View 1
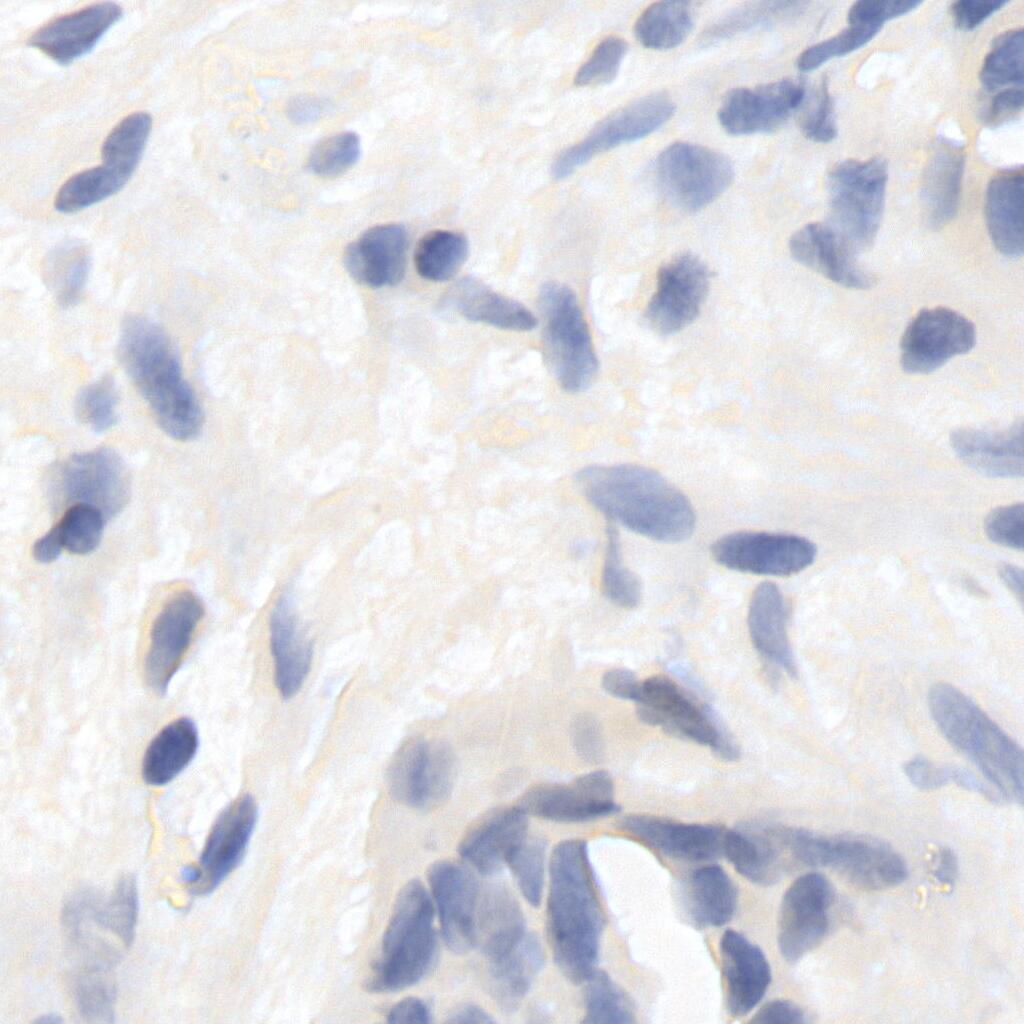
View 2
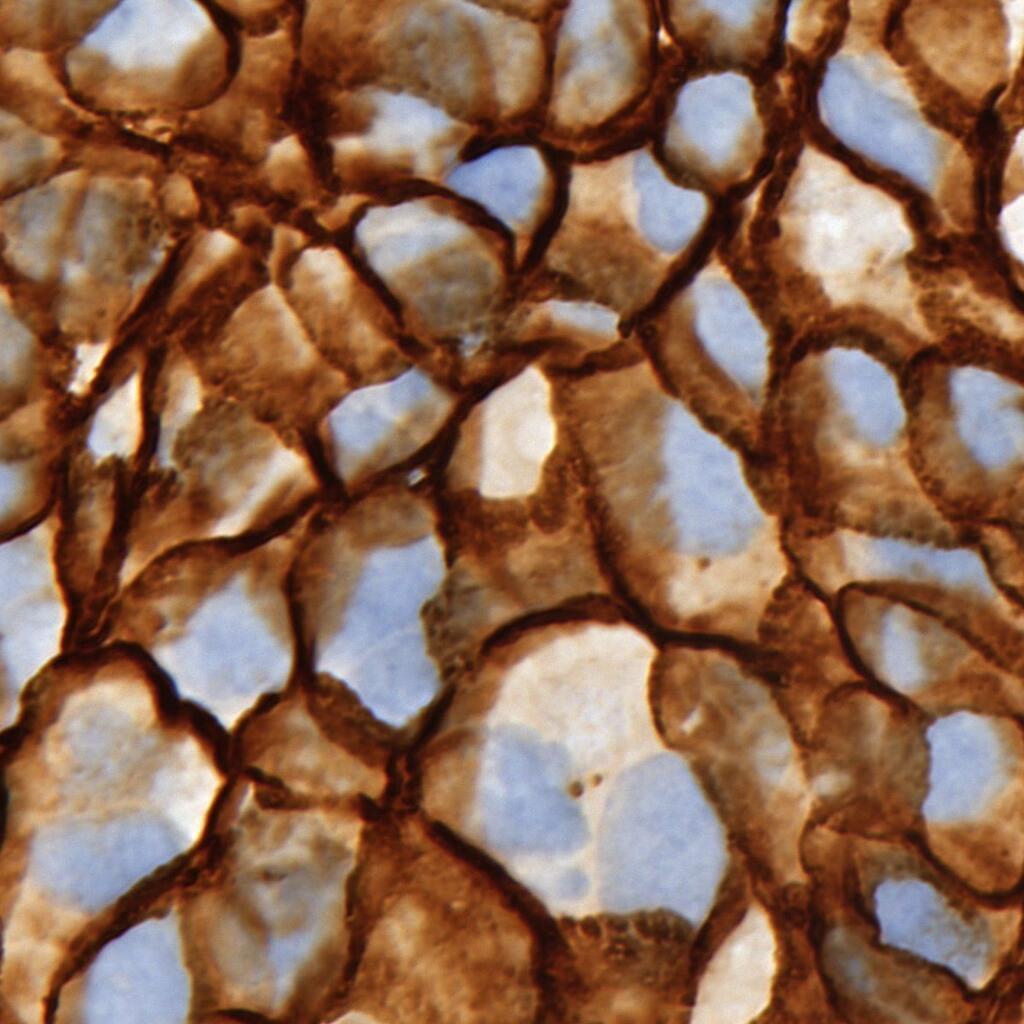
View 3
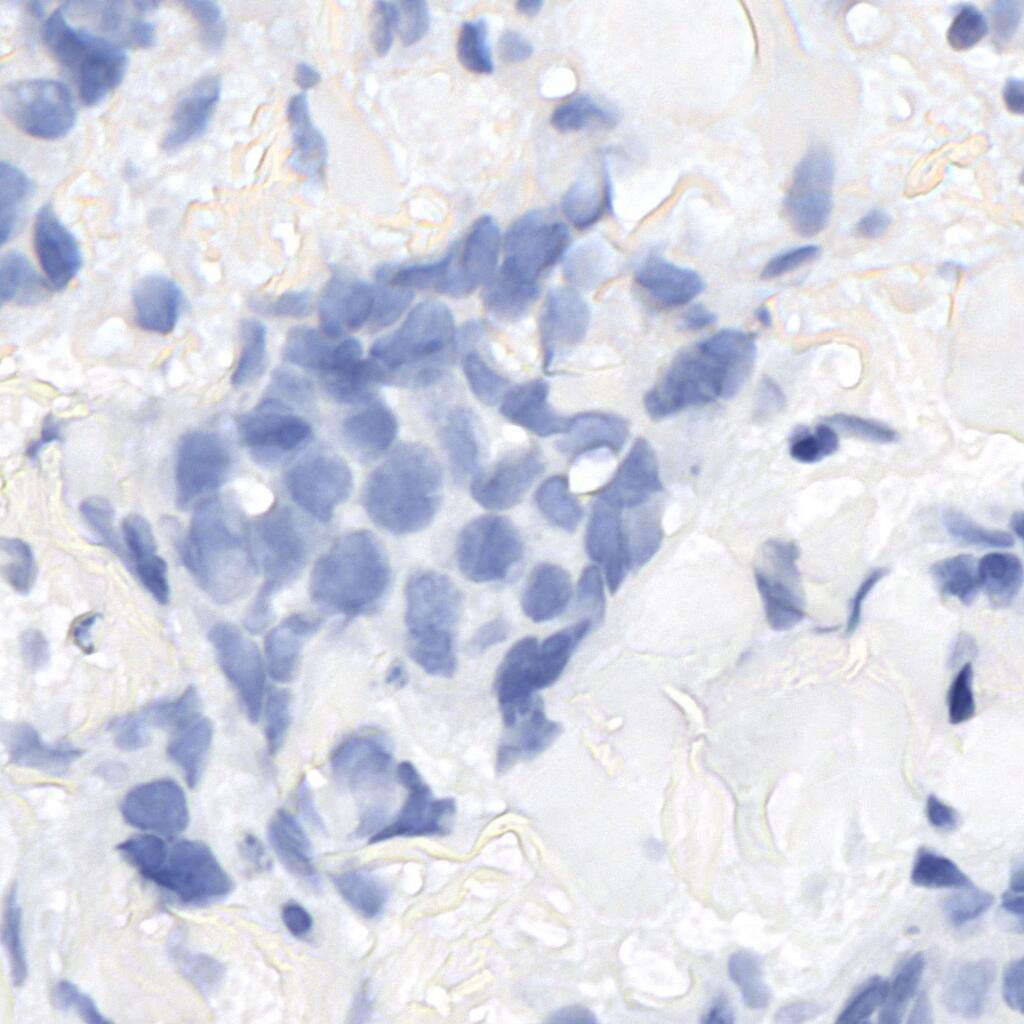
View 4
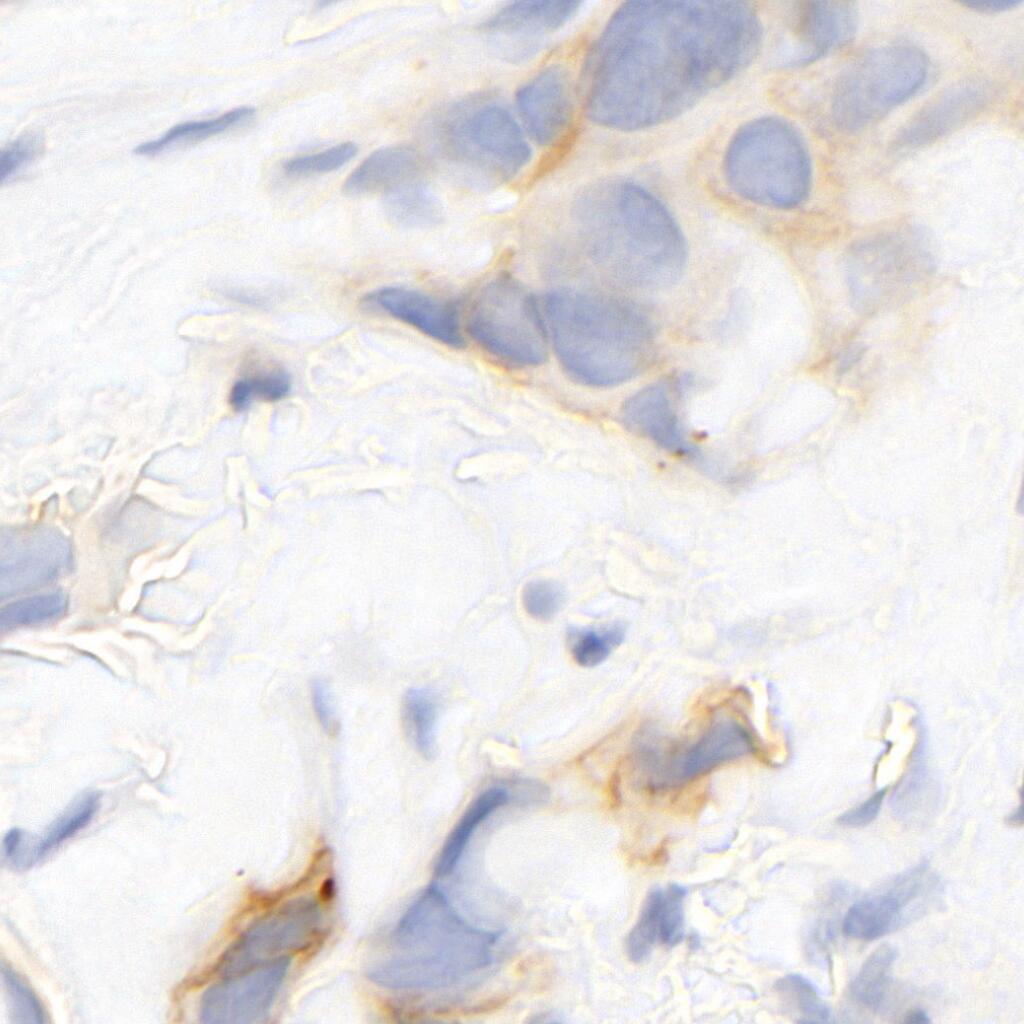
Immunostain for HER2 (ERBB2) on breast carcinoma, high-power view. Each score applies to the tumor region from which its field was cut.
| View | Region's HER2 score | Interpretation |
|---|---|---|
| 1 | 0 | negative |
| 2 | 3+ | positive |
| 3 | 0 | negative |
| 4 | 1+ | negative |